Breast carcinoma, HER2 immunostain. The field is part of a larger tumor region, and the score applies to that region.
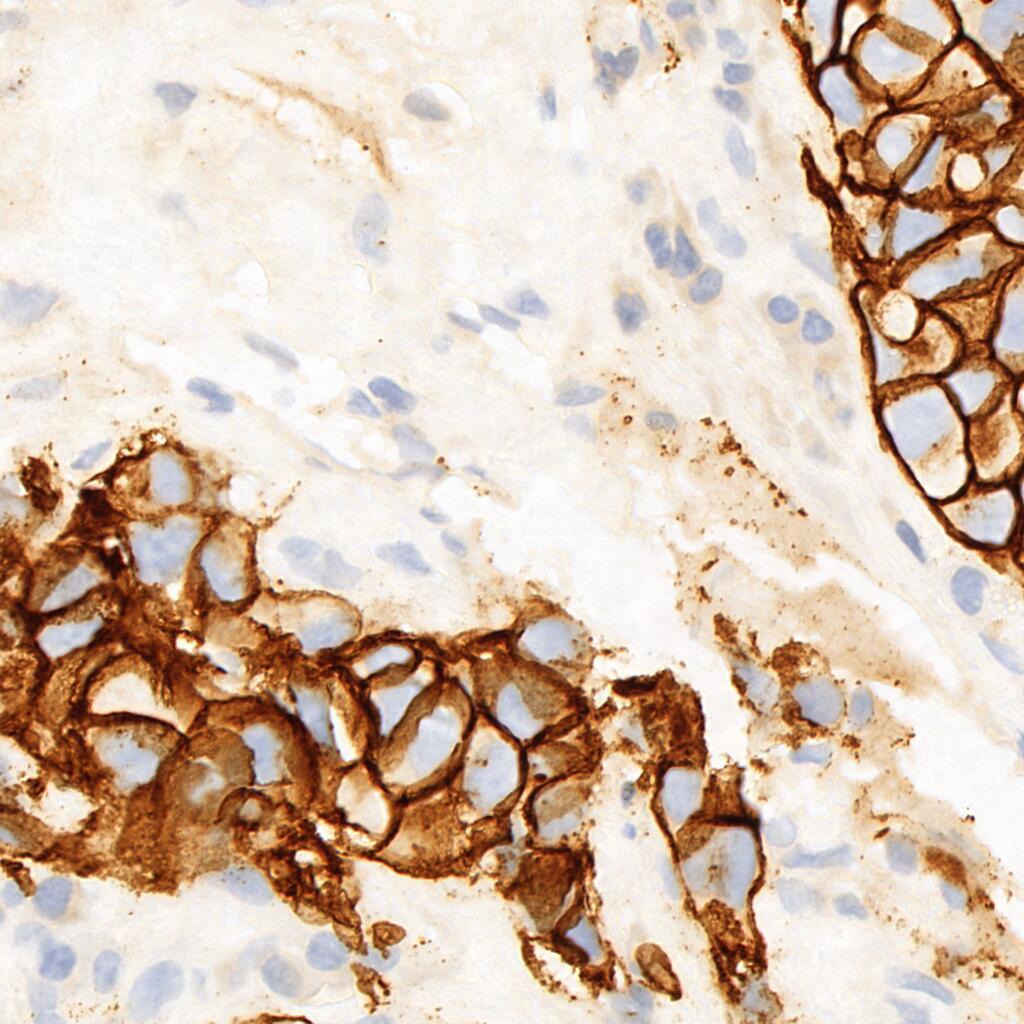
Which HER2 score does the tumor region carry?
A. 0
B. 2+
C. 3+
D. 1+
C. 3+